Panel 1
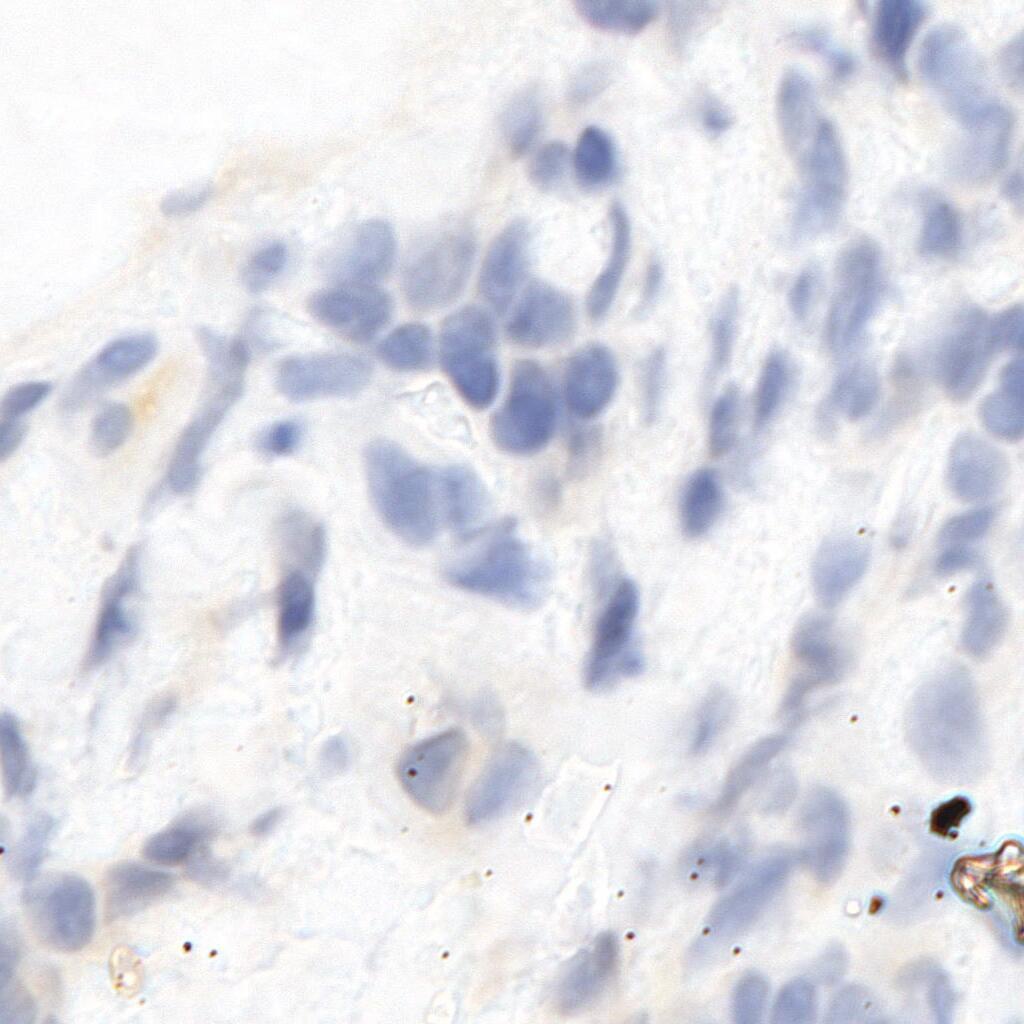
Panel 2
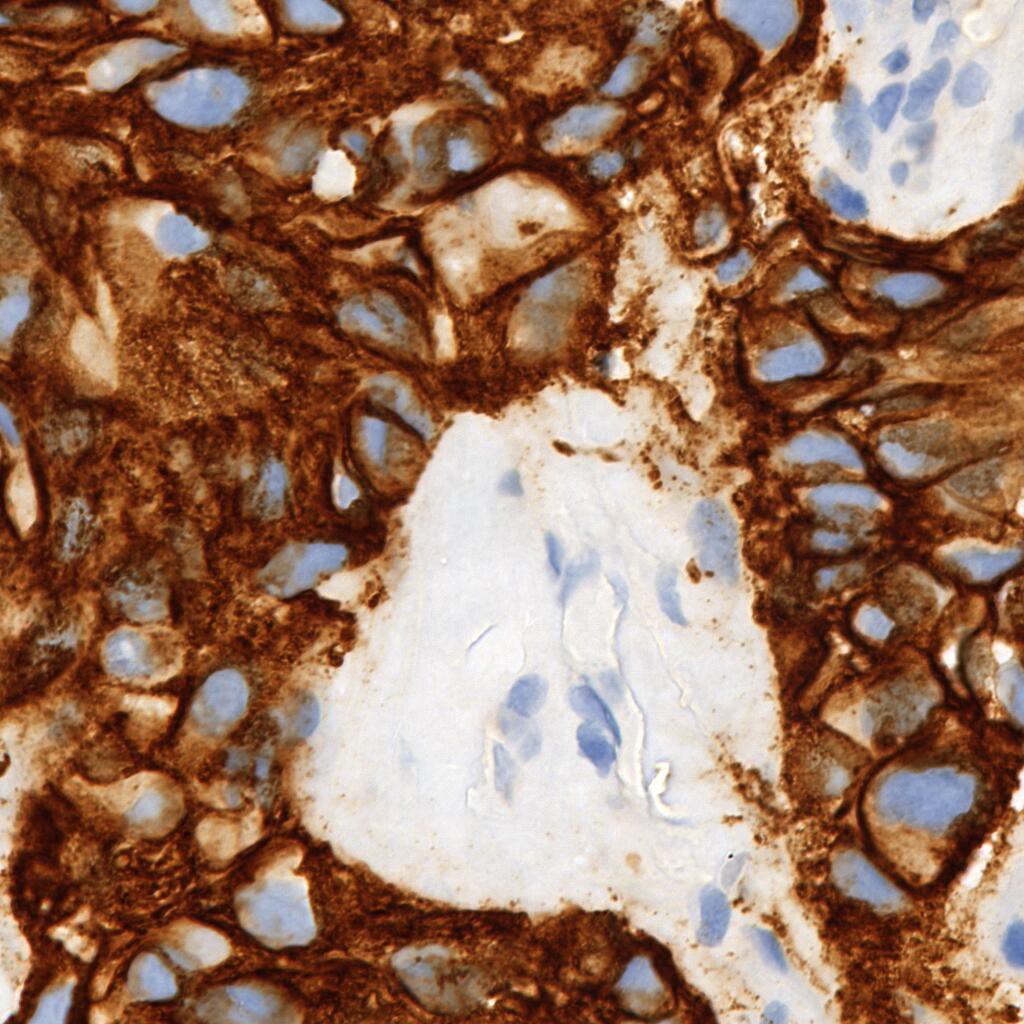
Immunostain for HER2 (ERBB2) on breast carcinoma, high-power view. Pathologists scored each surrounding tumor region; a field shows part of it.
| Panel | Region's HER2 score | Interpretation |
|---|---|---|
| 1 | 0 | negative |
| 2 | 3+ | positive |